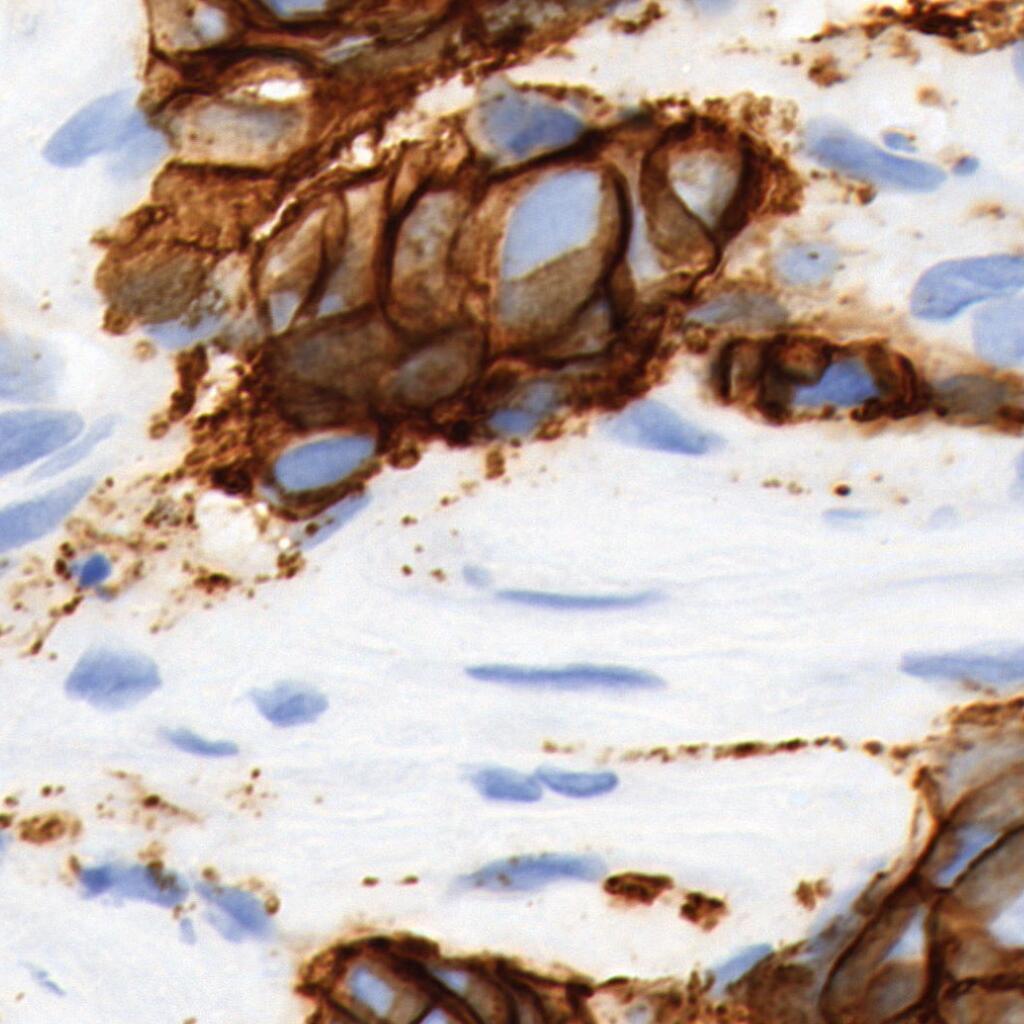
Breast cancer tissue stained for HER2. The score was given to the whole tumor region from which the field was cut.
Region's HER2 IHC score: 3+, positive. This score means intense, complete circumferential membrane staining in over 10% of tumor cells.